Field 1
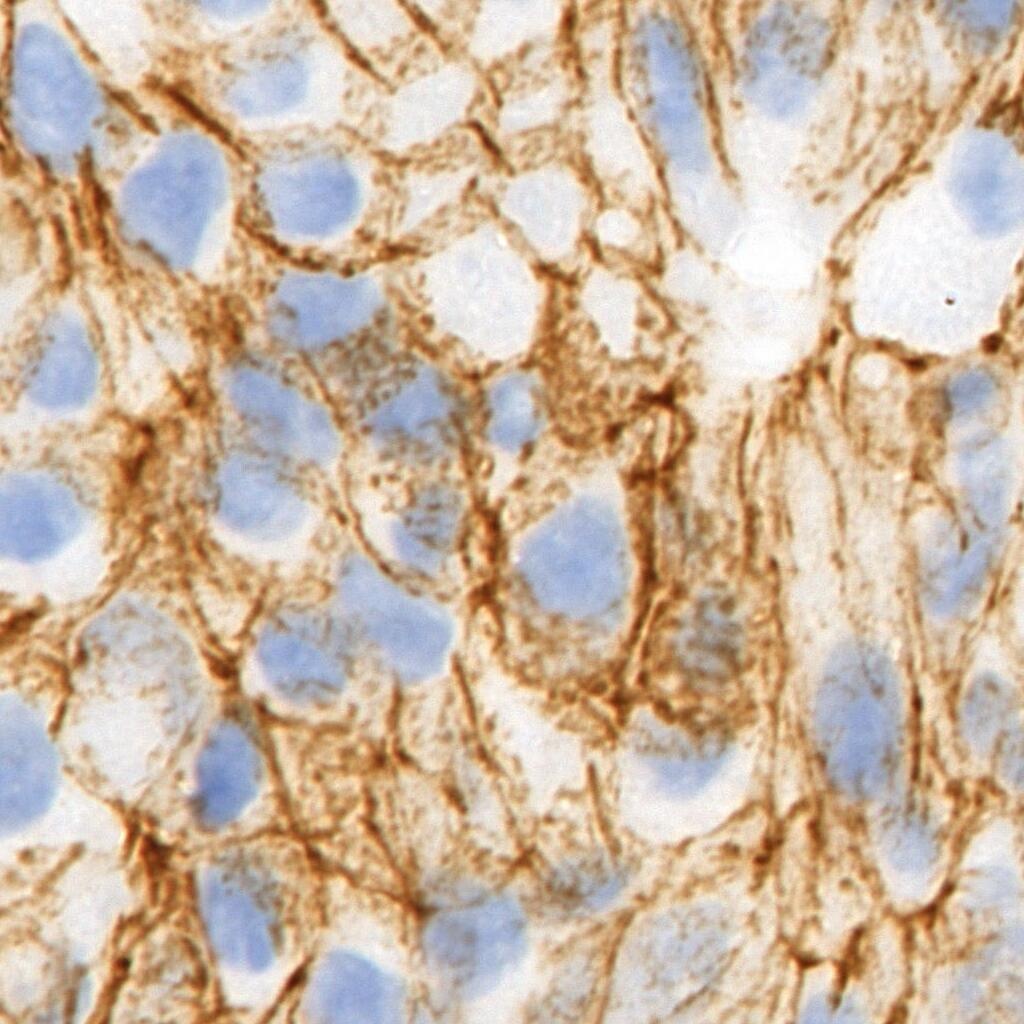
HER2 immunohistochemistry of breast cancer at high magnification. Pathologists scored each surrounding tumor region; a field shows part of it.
HER2 score of the region: 2+
Interpretation: equivocal
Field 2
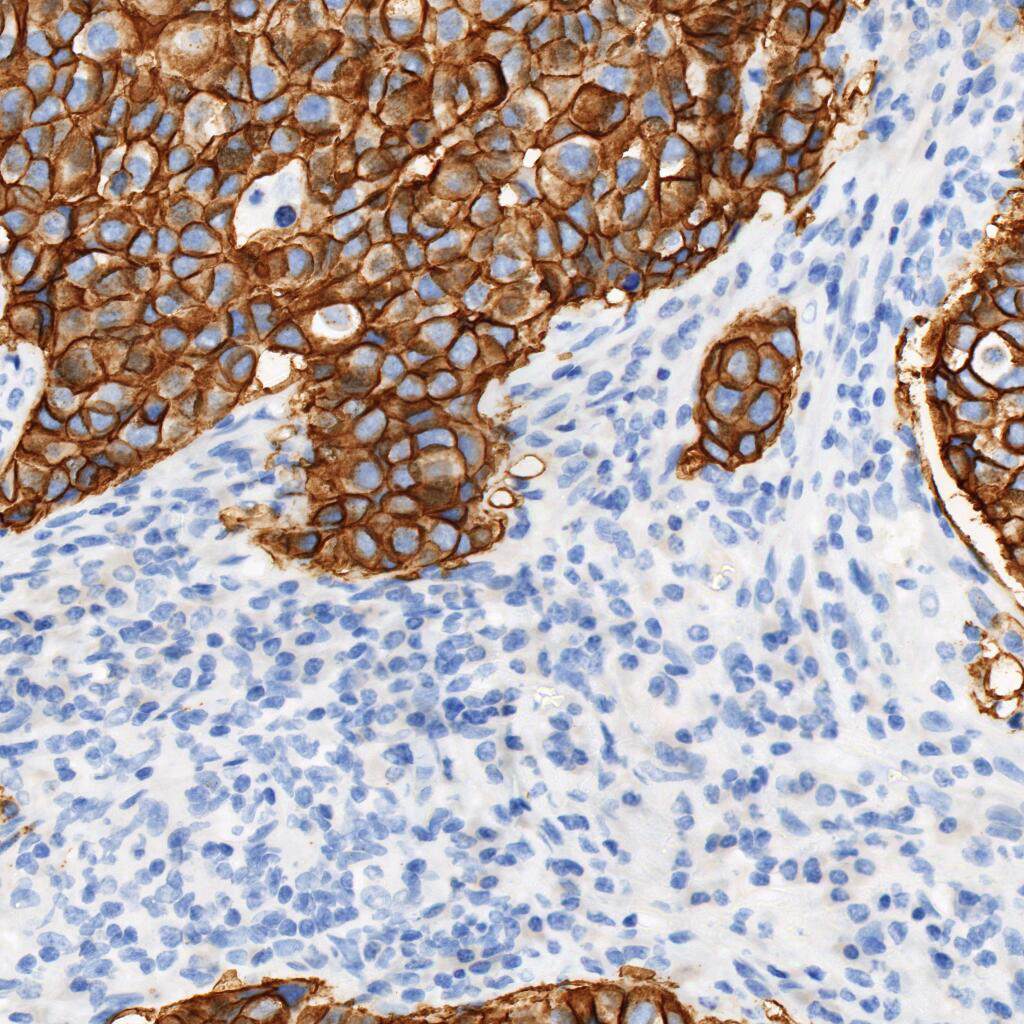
IHC score of the tumor region: 3+
Interpretation: positive
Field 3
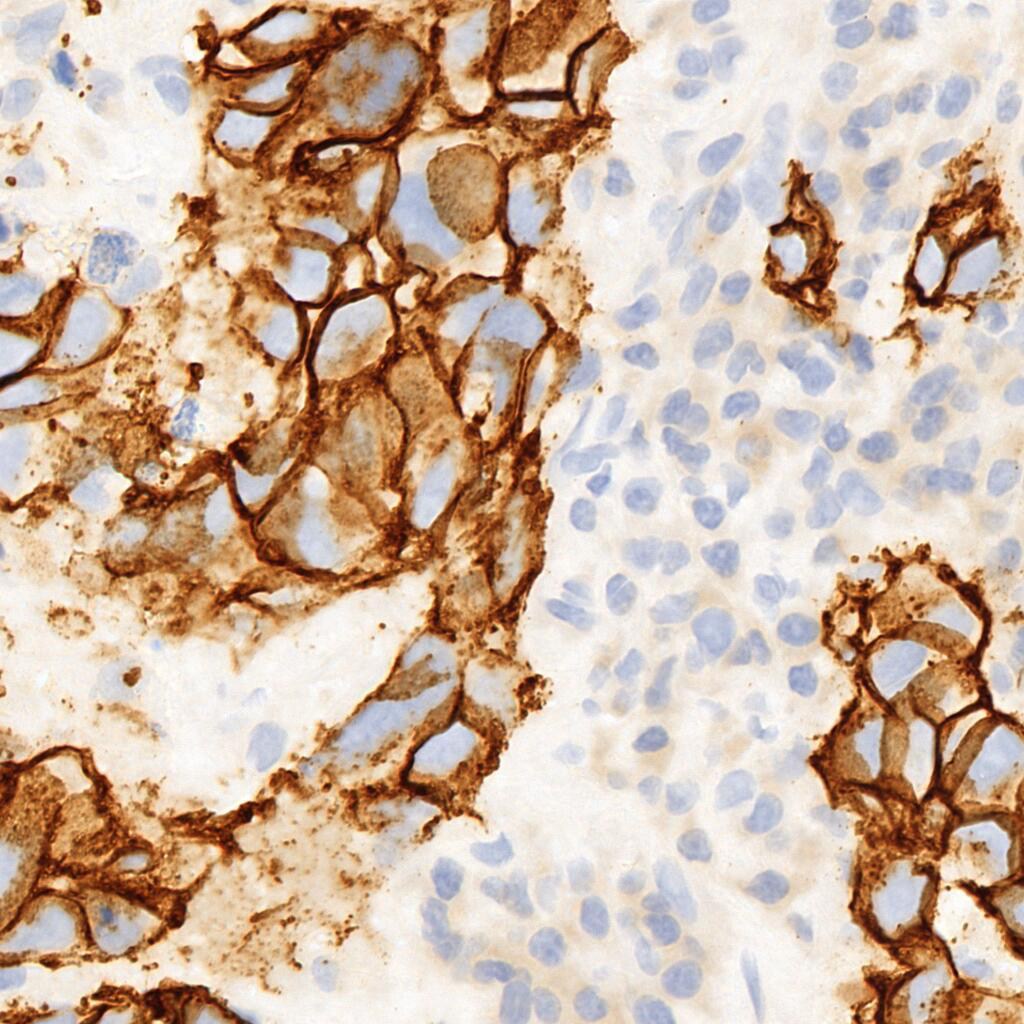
HER2 score of the region: 3+
Interpretation: positive
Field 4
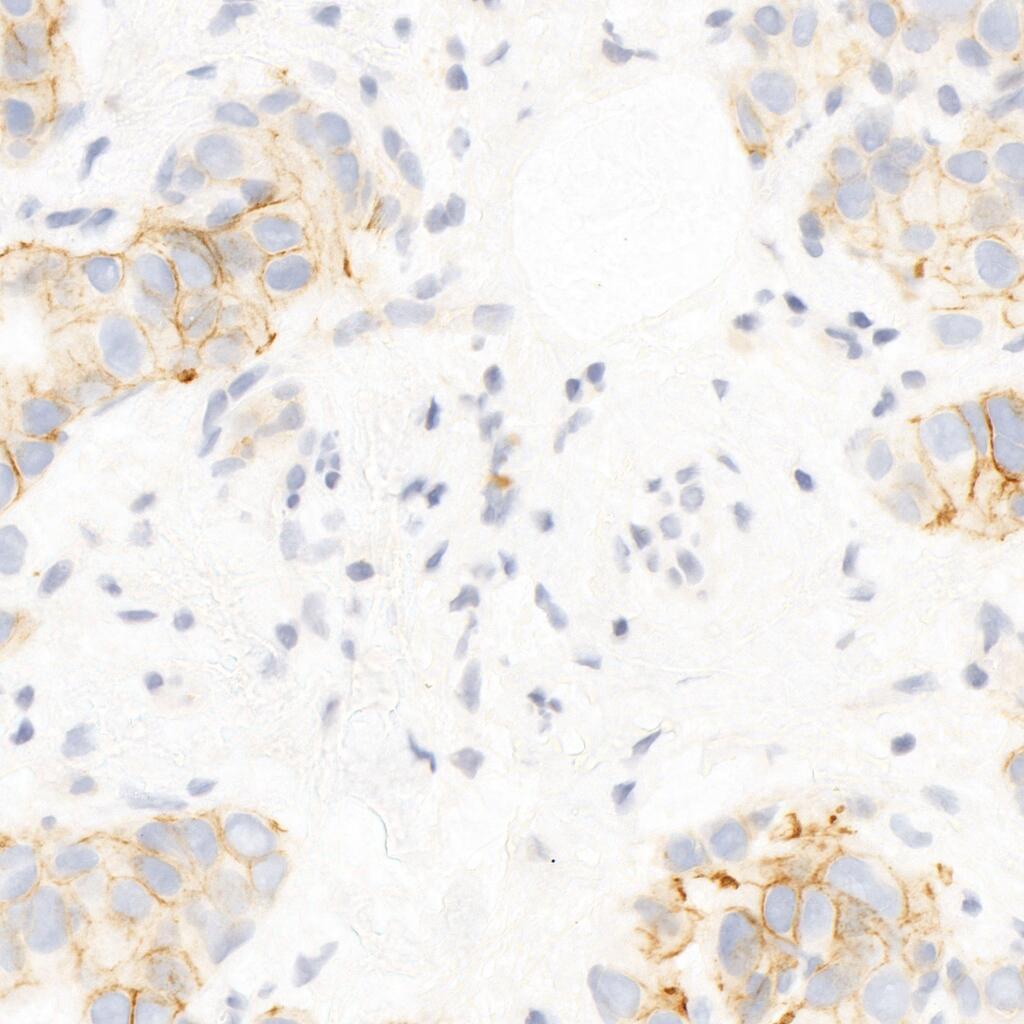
Region's HER2 IHC score: 1+
Interpretation: negative